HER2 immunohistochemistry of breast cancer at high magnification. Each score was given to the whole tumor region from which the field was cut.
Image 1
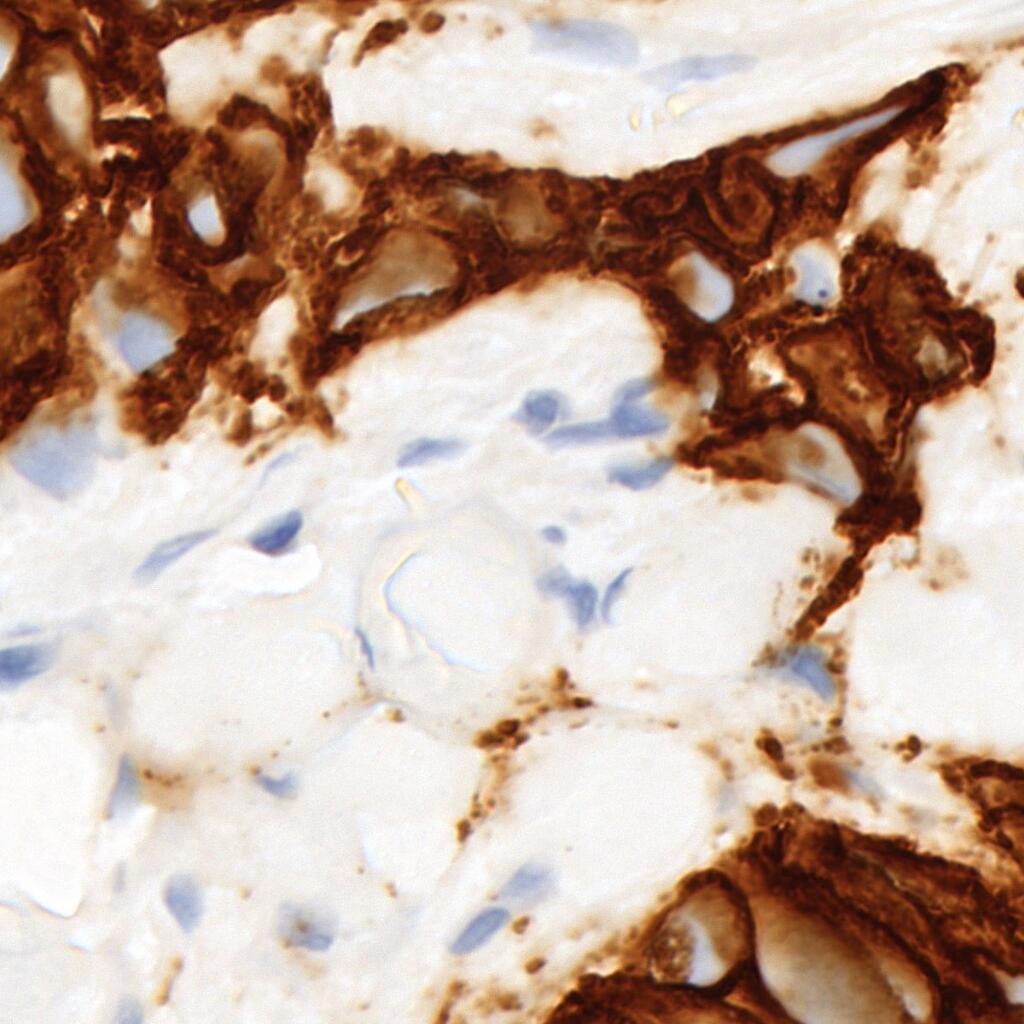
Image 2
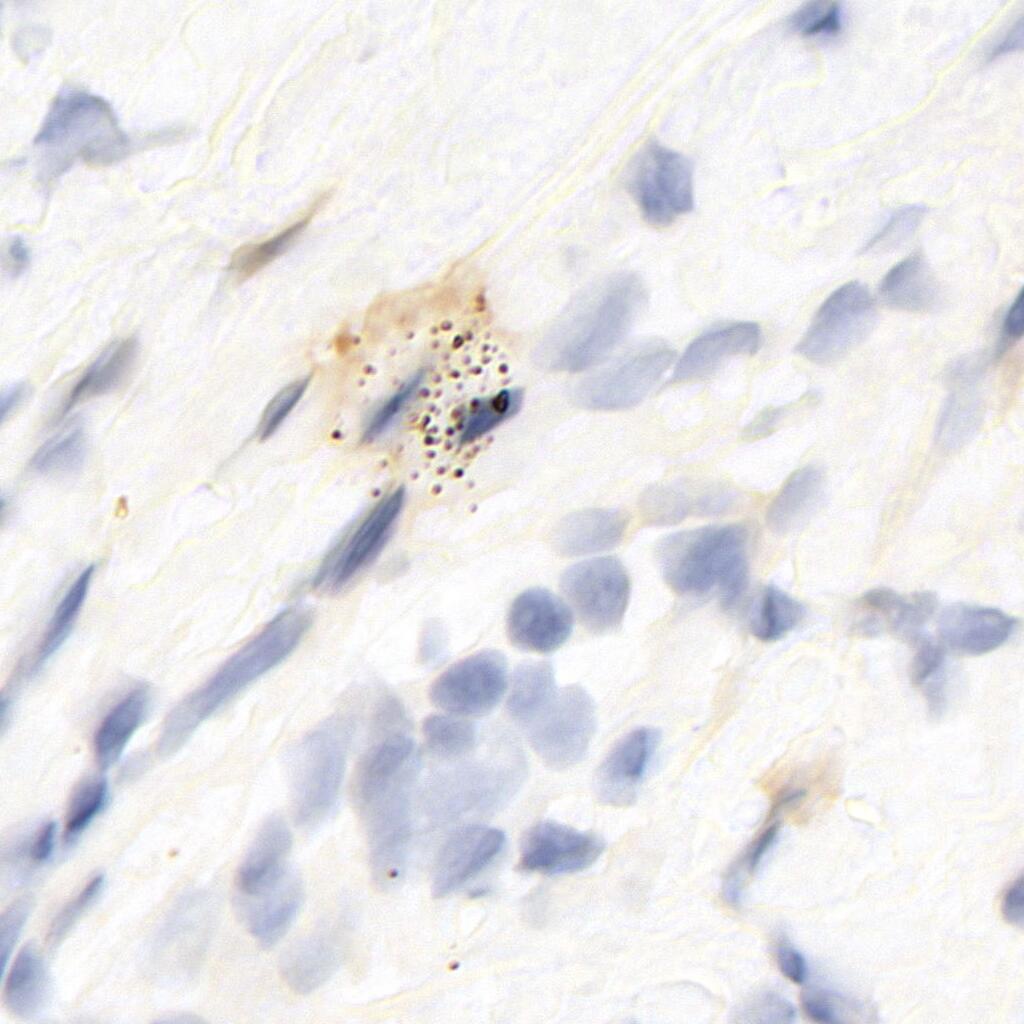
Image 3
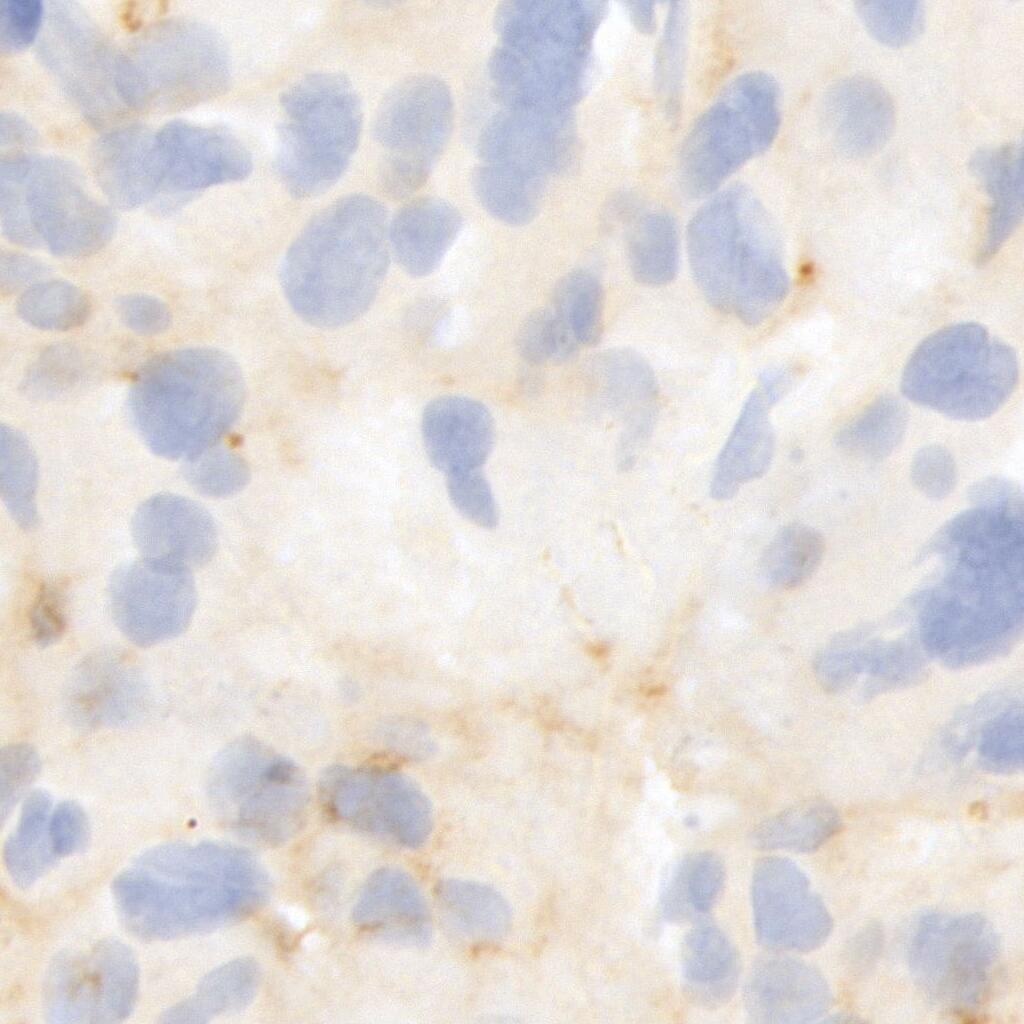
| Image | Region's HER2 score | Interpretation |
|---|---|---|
| 1 | 3+ | positive |
| 2 | 0 | negative |
| 3 | 1+ | negative |